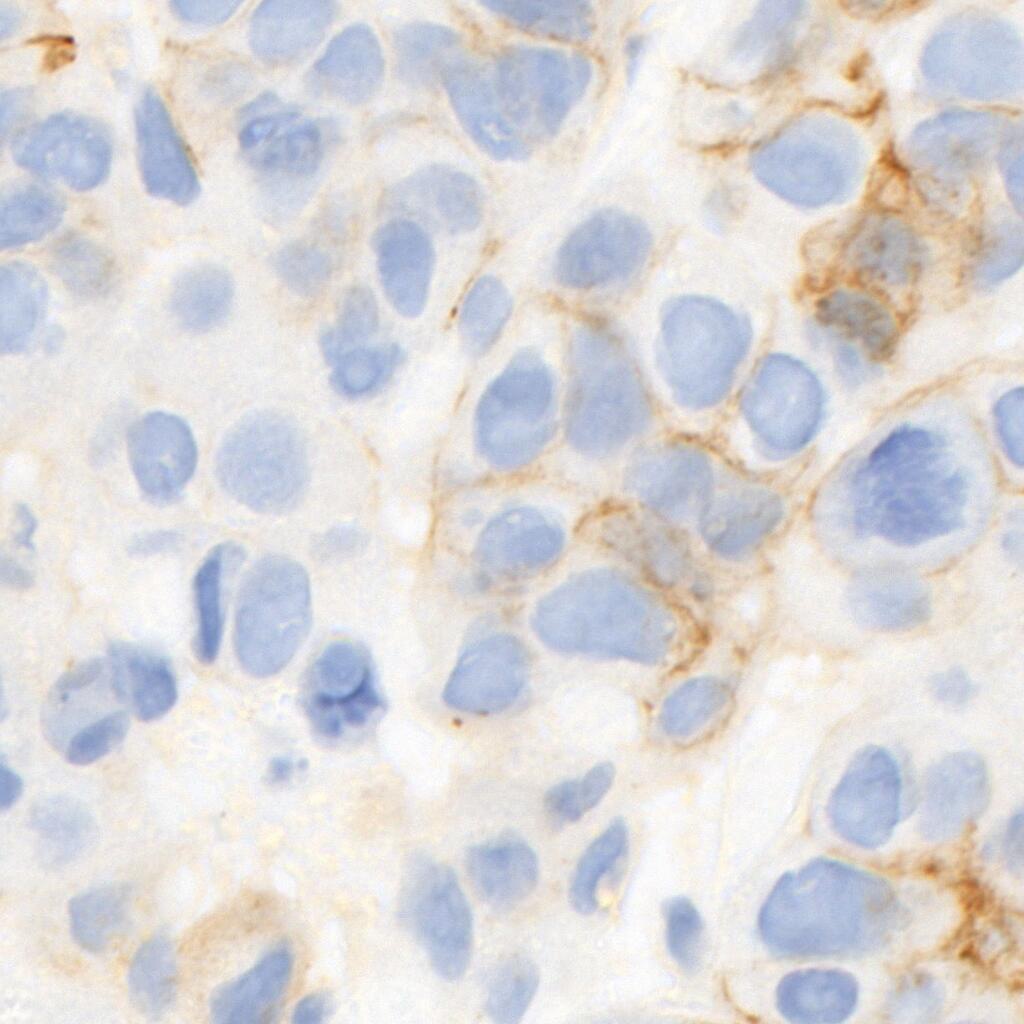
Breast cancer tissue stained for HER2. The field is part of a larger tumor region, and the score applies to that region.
IHC score of the tumor region: 1+, negative.